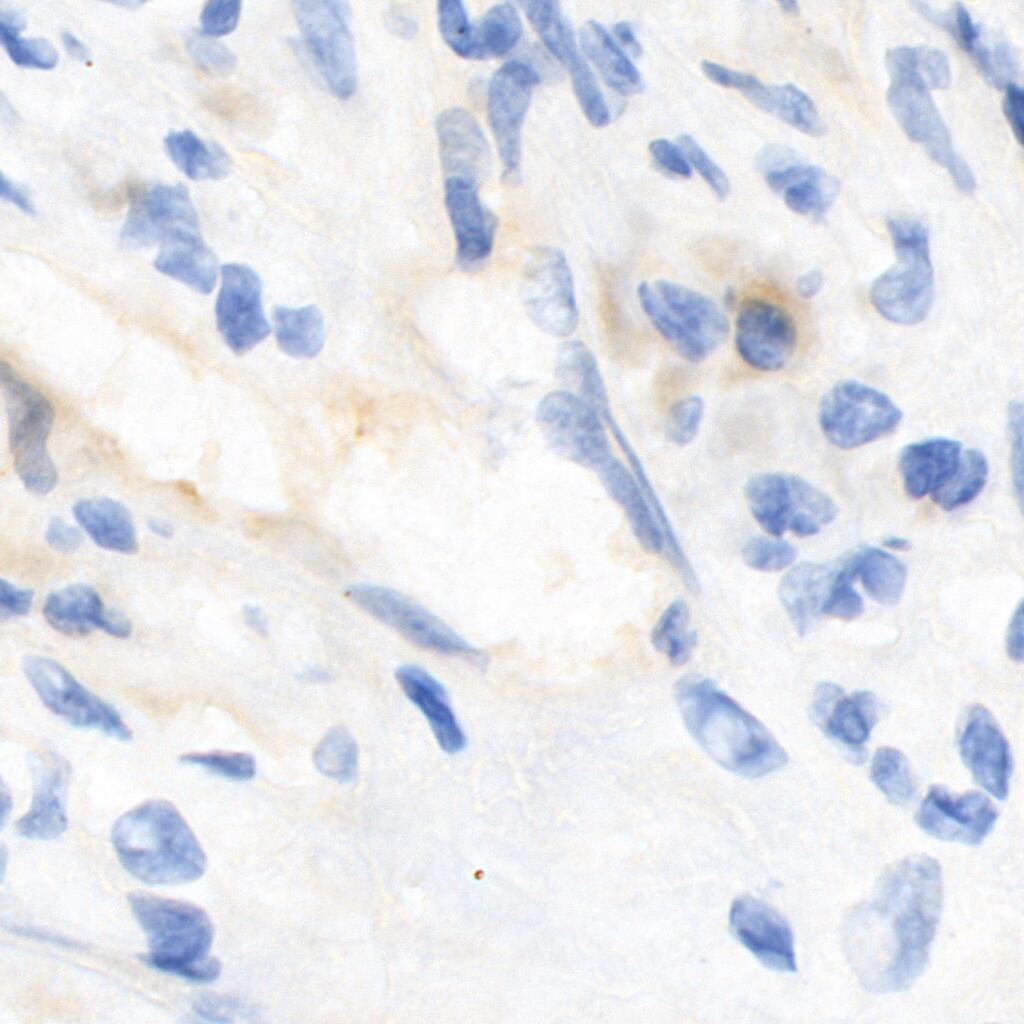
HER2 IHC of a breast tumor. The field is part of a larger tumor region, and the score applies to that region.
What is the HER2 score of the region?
HER2 score of the region: 0 (negative).